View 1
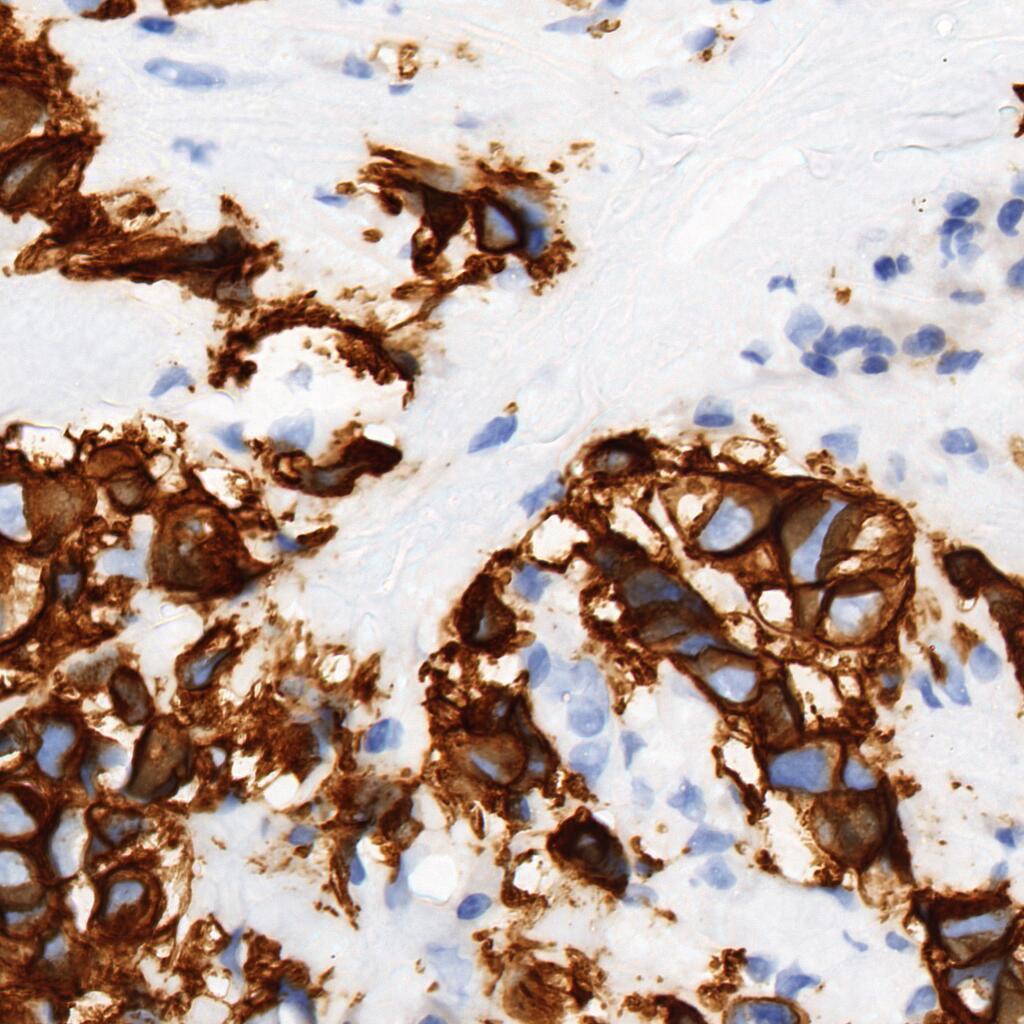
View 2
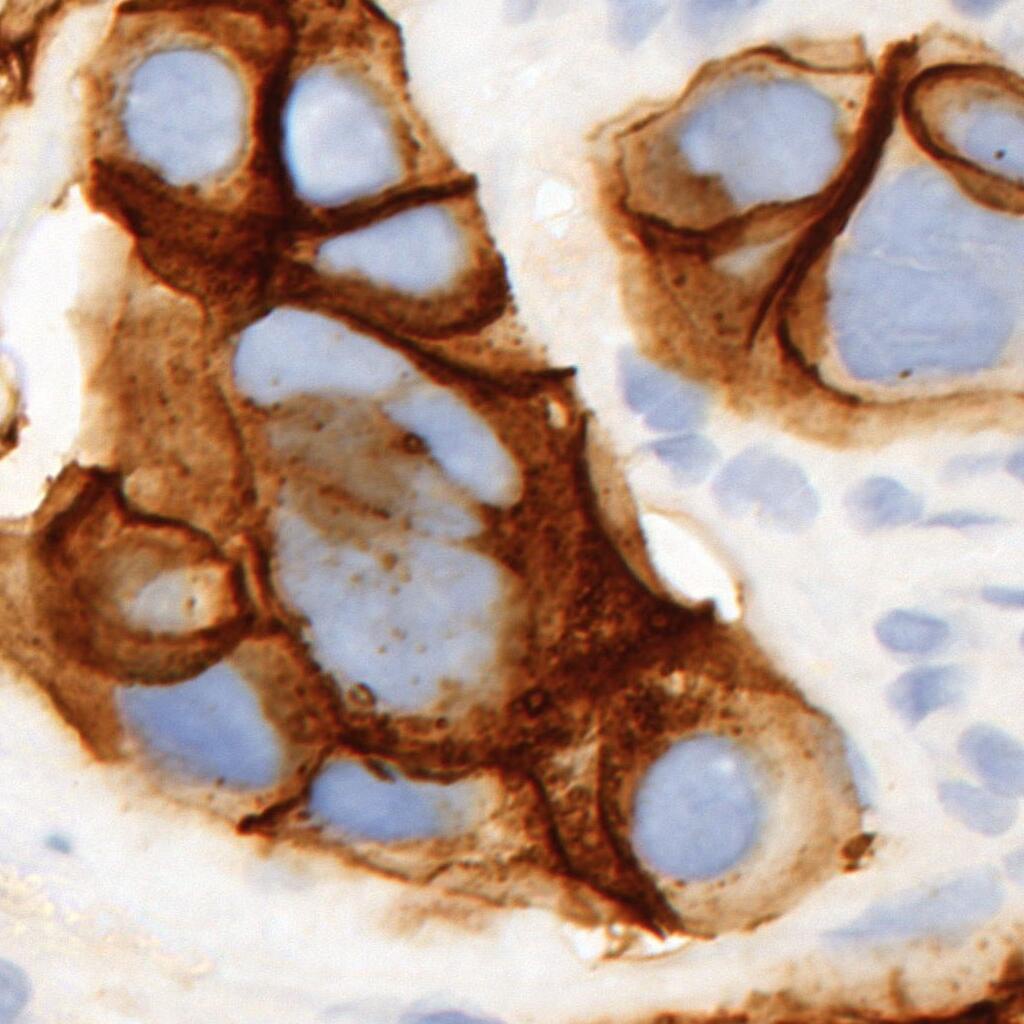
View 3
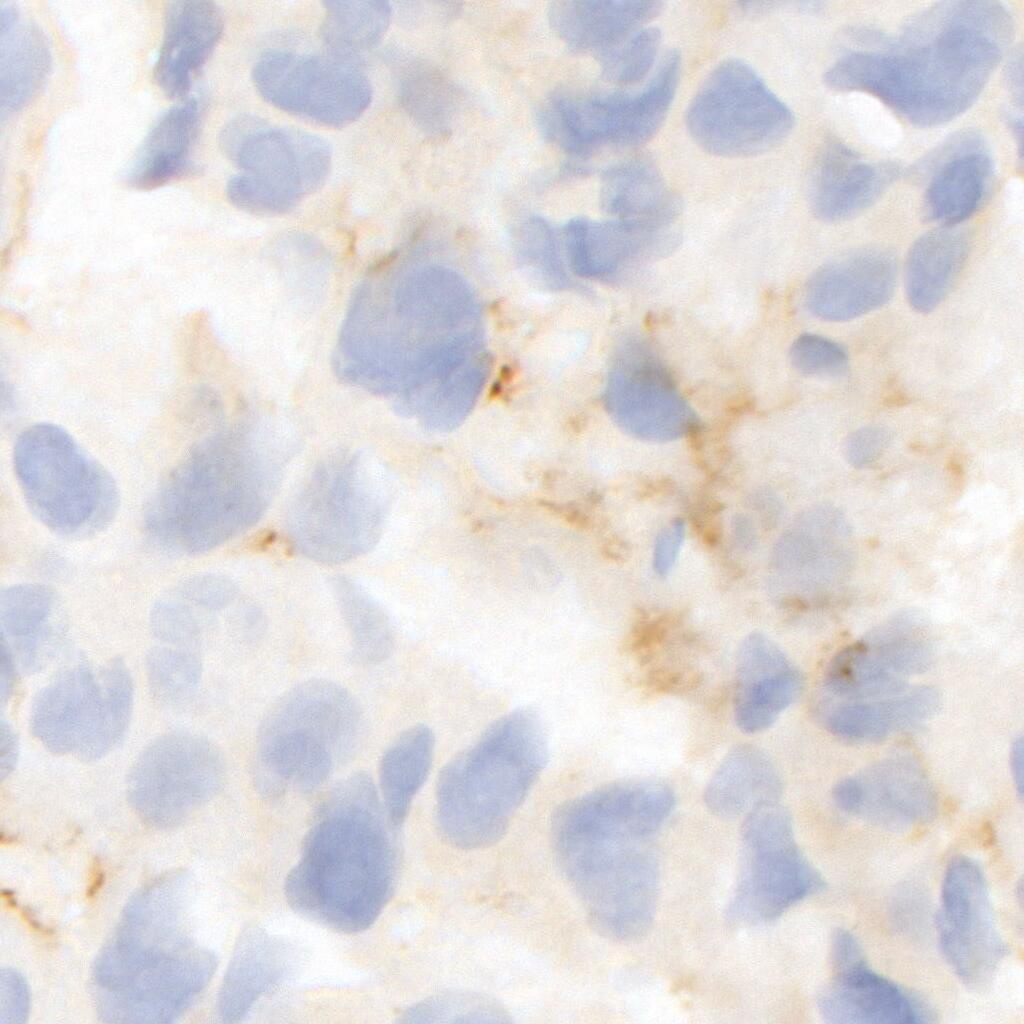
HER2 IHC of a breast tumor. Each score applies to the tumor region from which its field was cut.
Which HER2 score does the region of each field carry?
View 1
HER2 score of the region: 3+, positive.
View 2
Region's HER2 IHC score: 3+, positive.
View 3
The region scores 1+, which is negative.